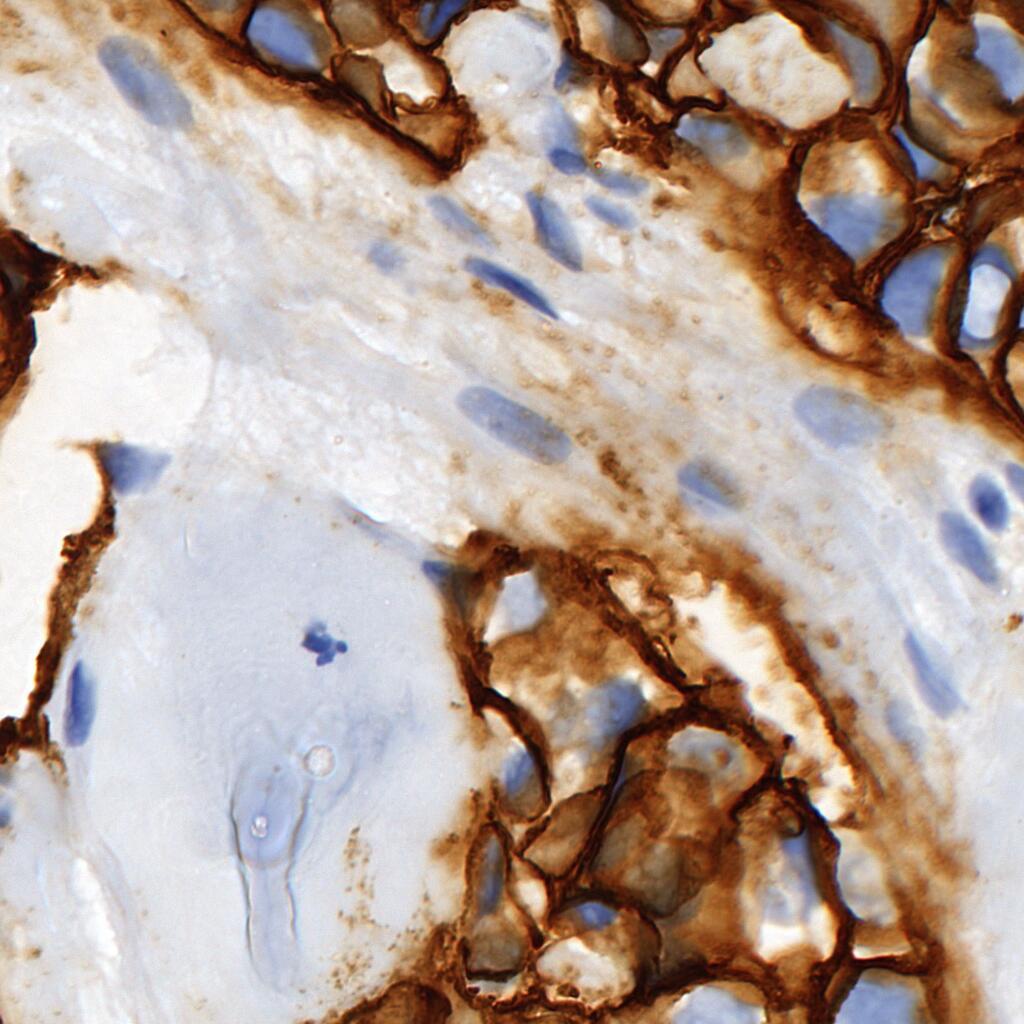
Breast cancer tissue stained for HER2.
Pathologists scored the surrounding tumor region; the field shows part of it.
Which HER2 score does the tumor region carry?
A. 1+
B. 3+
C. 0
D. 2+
B. 3+